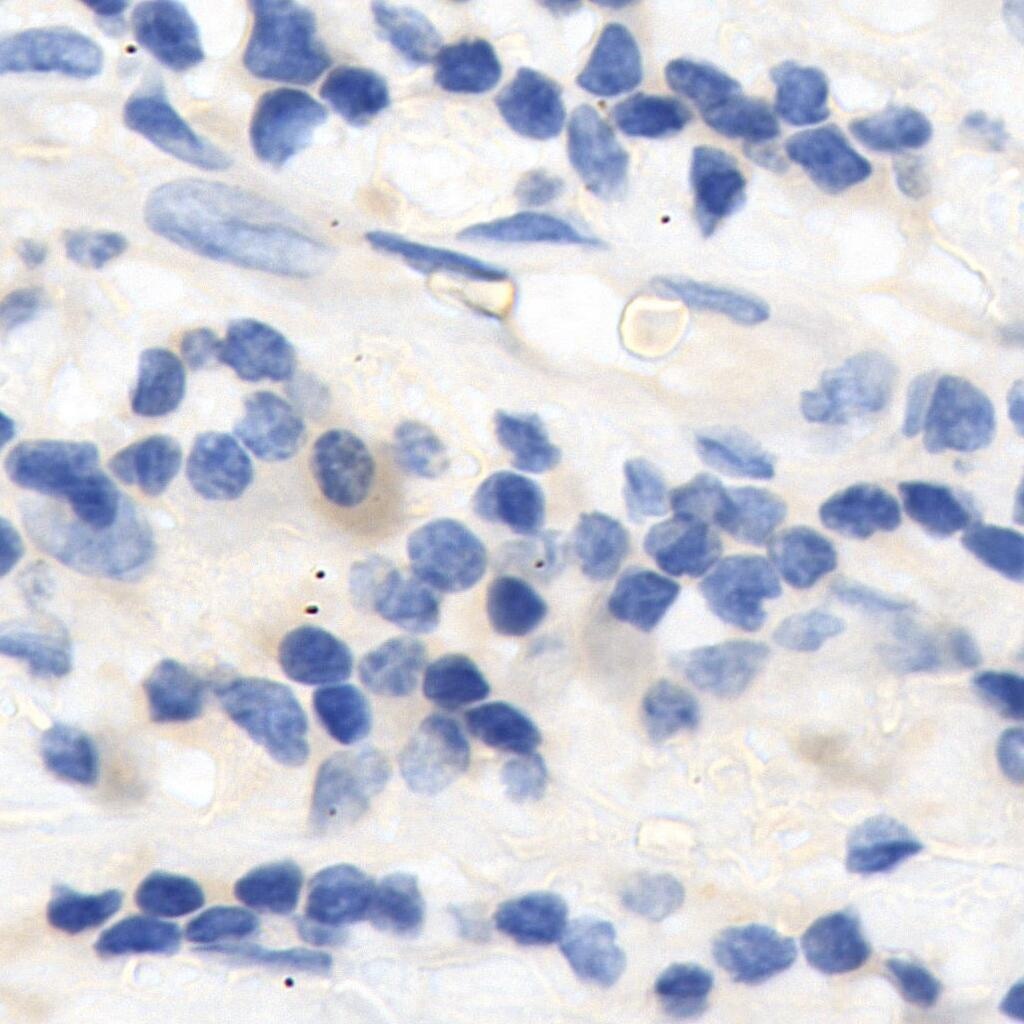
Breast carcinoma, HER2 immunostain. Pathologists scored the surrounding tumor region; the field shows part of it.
Region's HER2 IHC score: 0 (negative).